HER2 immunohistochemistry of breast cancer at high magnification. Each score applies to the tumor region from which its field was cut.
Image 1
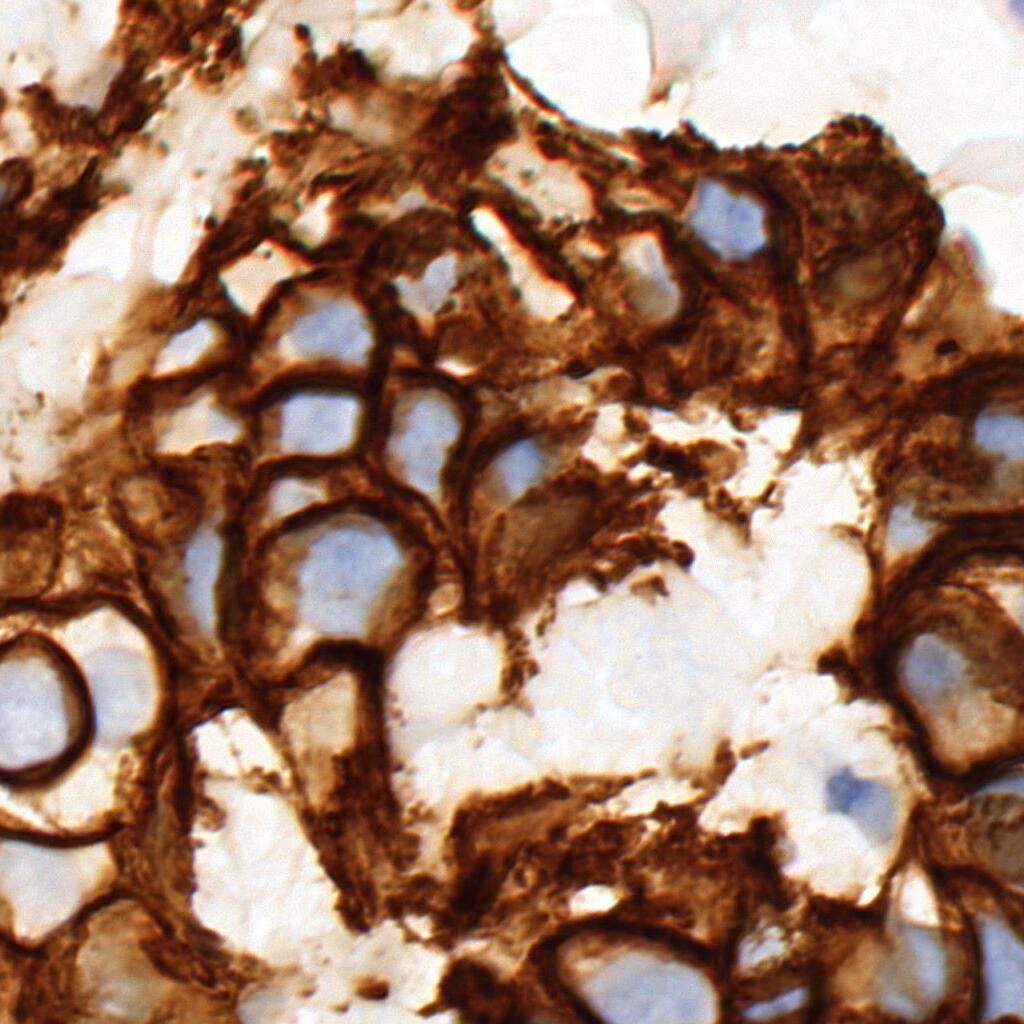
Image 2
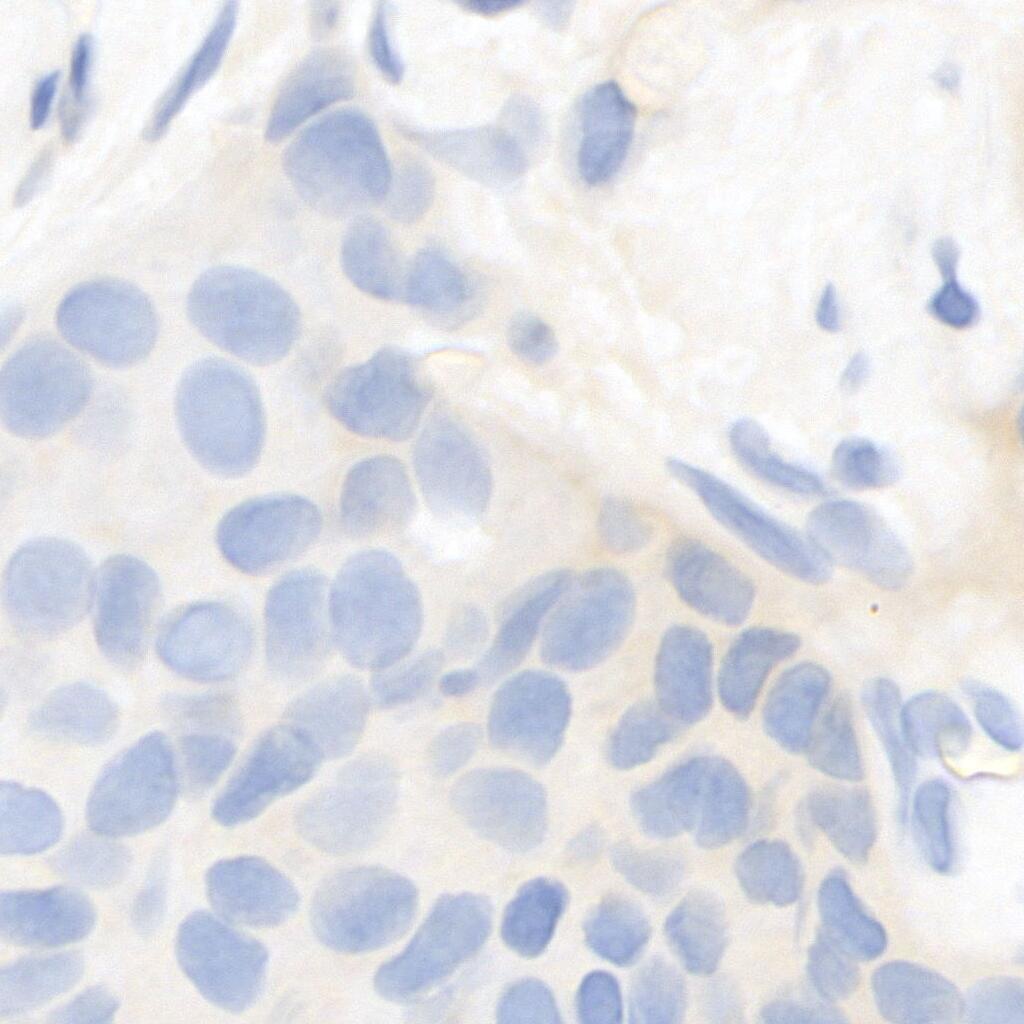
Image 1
{"region_her2_score": "3+", "interpretation": "positive"}
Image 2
{"region_her2_score": "0", "interpretation": "negative"}